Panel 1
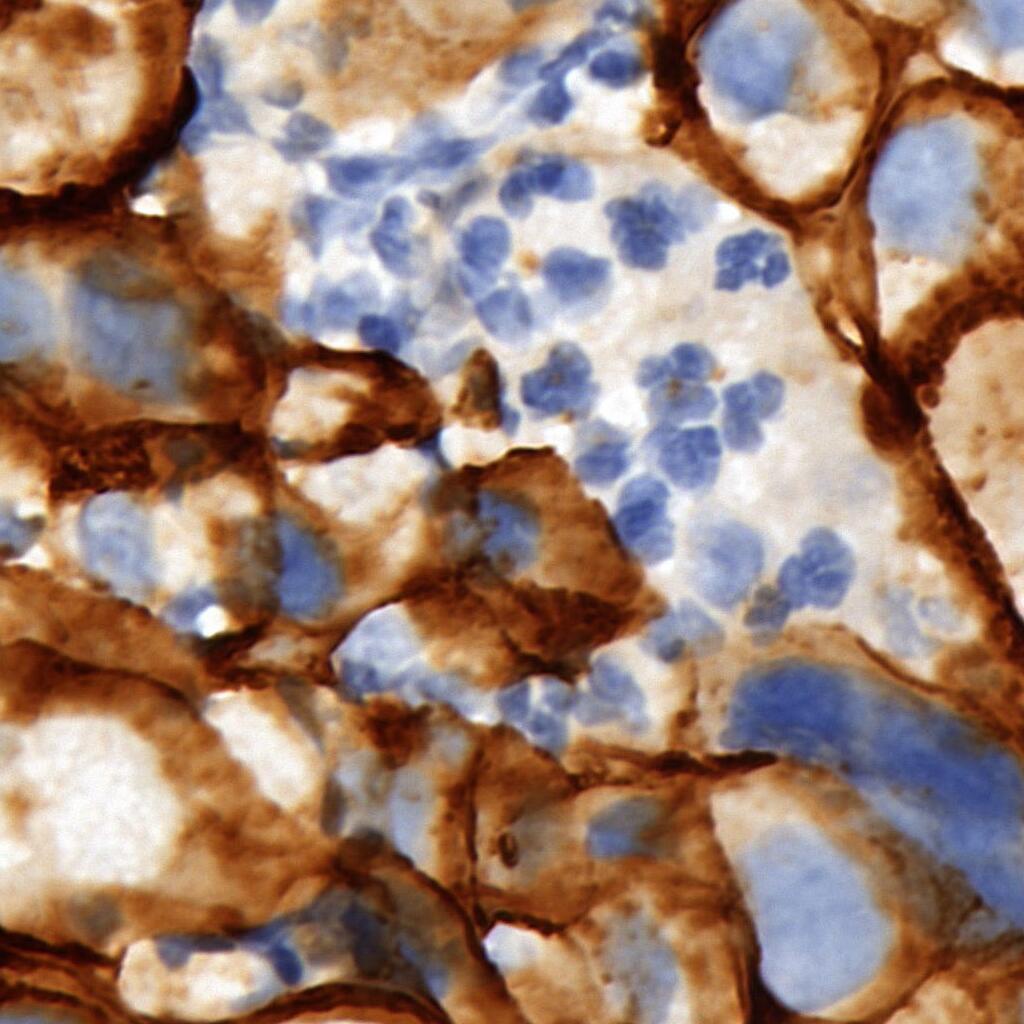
Breast cancer tissue stained for HER2.
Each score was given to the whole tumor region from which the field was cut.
The region scores 3+, which is positive.
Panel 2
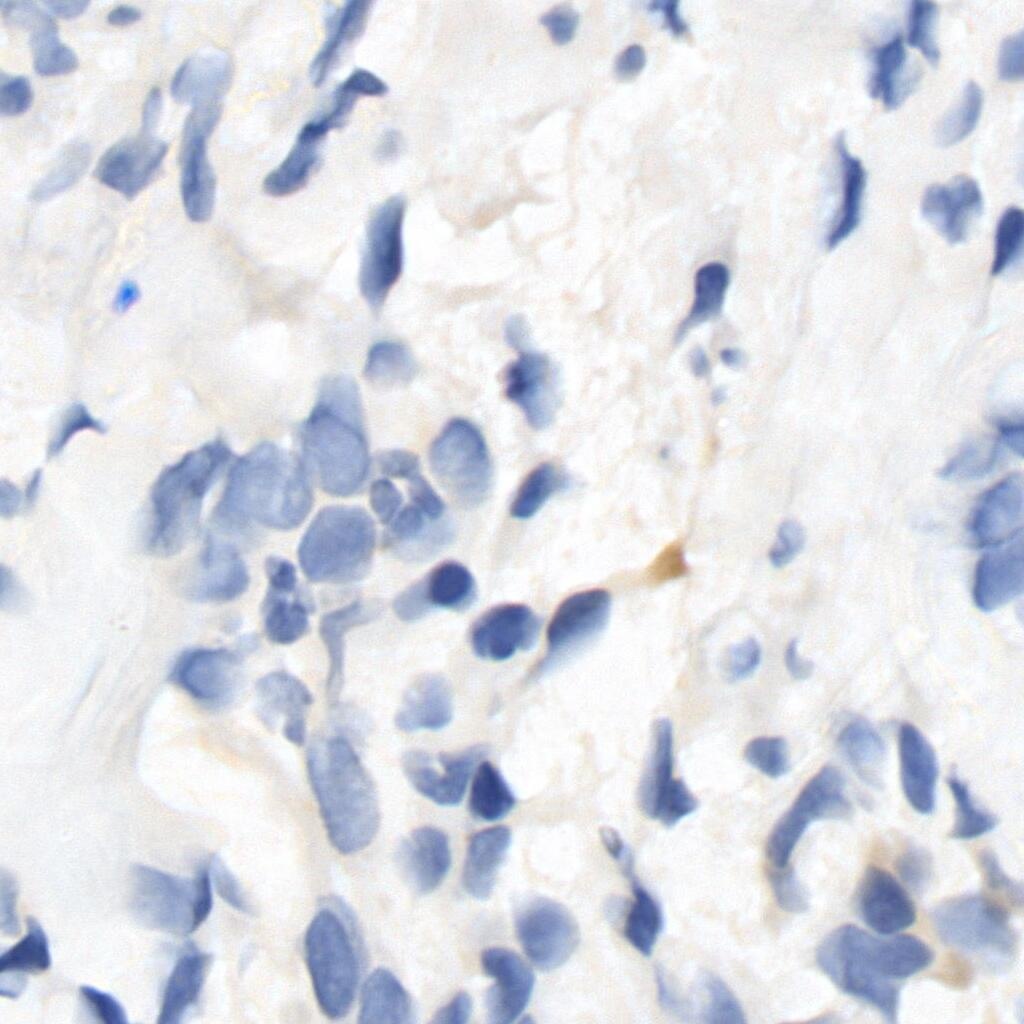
The region is negative for HER2 by immunohistochemistry (score 0).